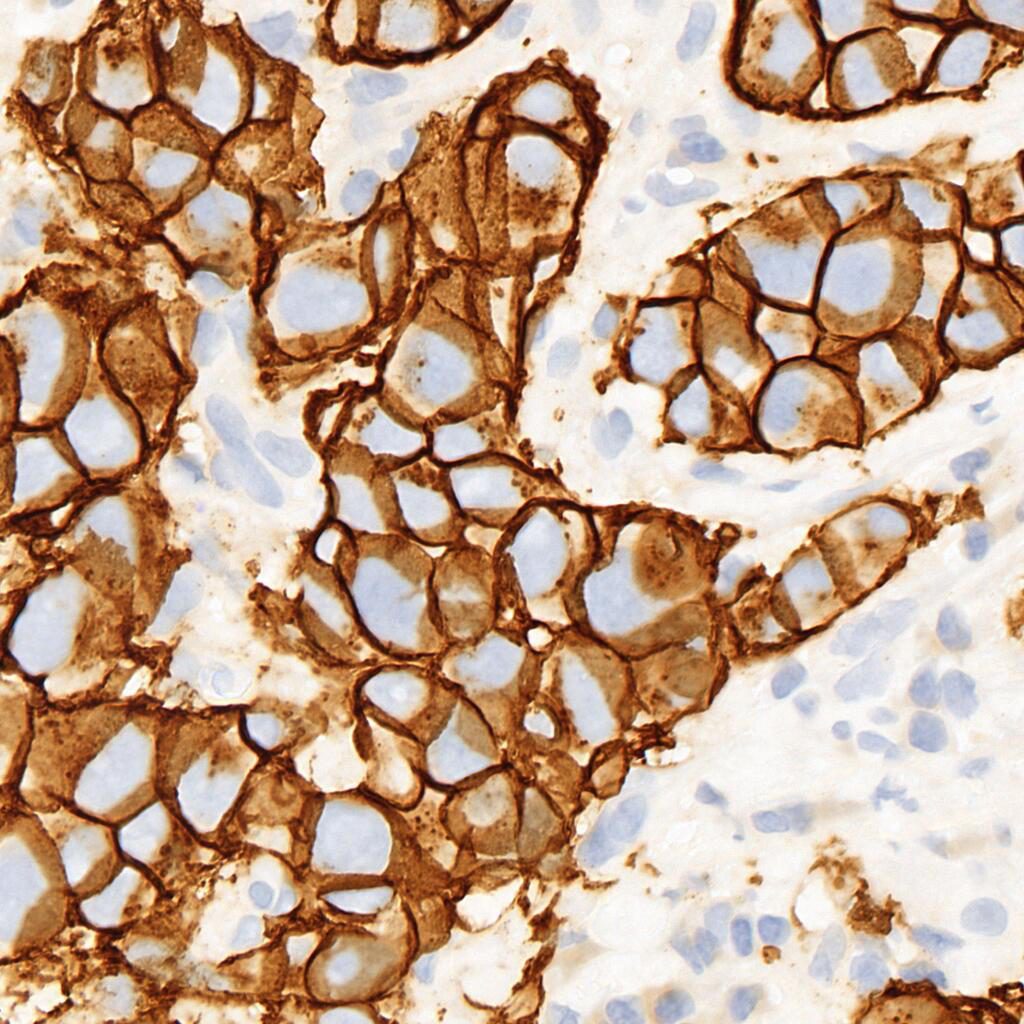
Breast carcinoma, HER2 immunostain.
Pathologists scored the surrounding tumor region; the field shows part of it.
The region is positive for HER2 by immunohistochemistry (score 3+).